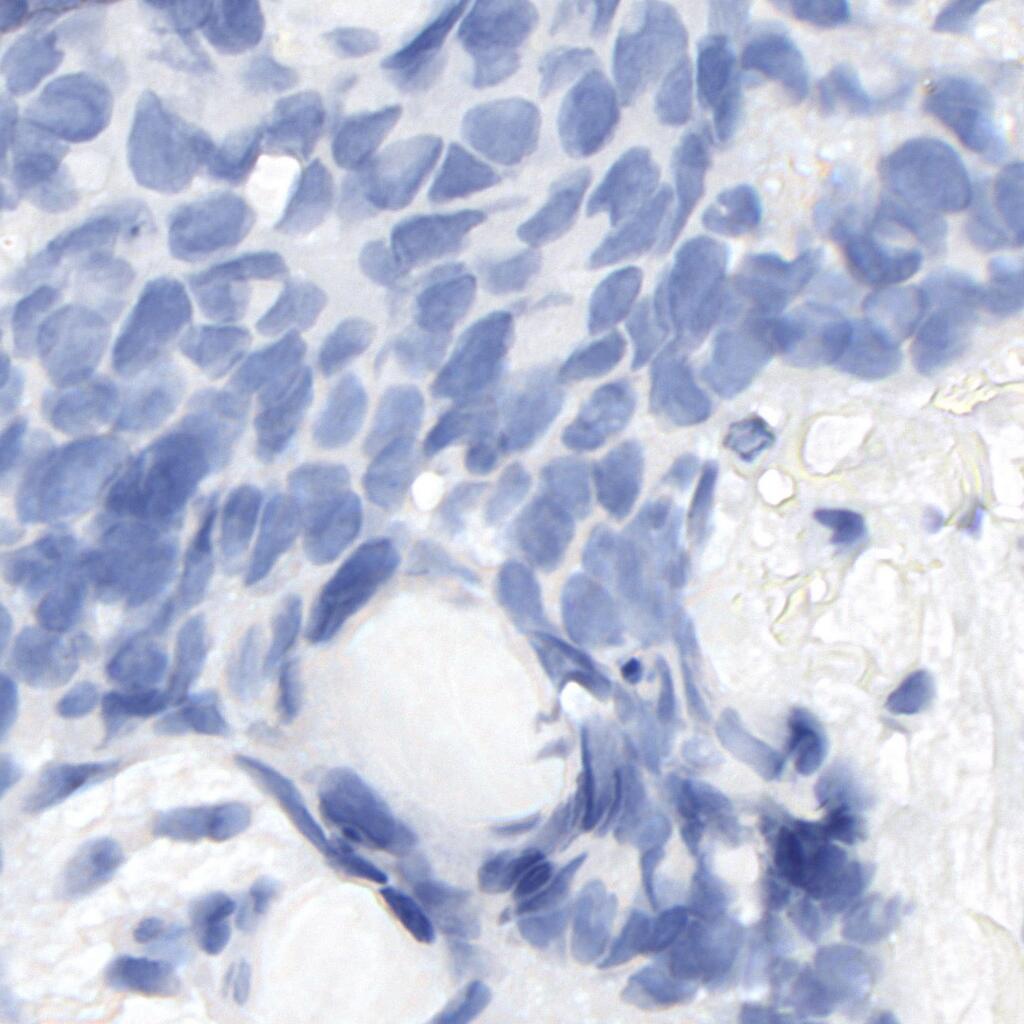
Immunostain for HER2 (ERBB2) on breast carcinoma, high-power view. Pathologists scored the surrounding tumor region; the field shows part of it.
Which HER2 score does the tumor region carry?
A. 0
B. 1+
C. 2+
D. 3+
A. 0